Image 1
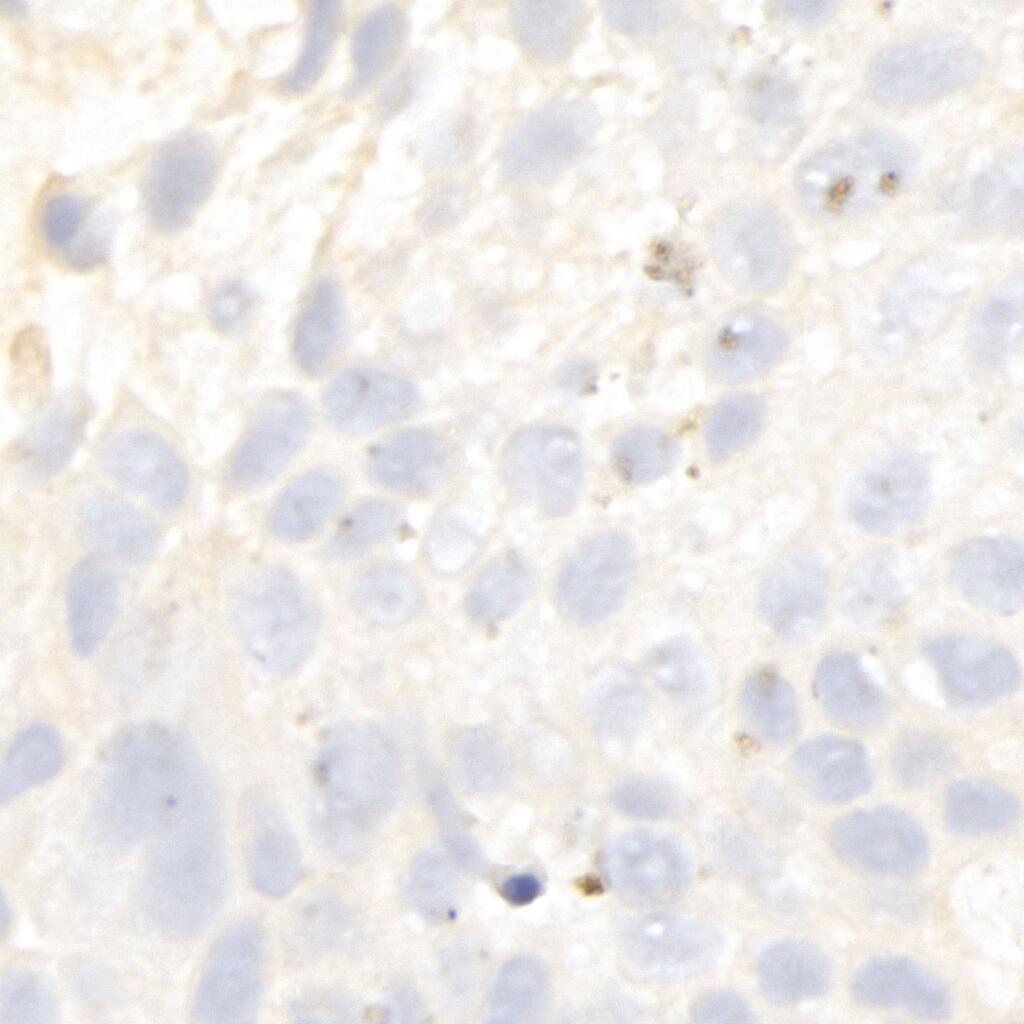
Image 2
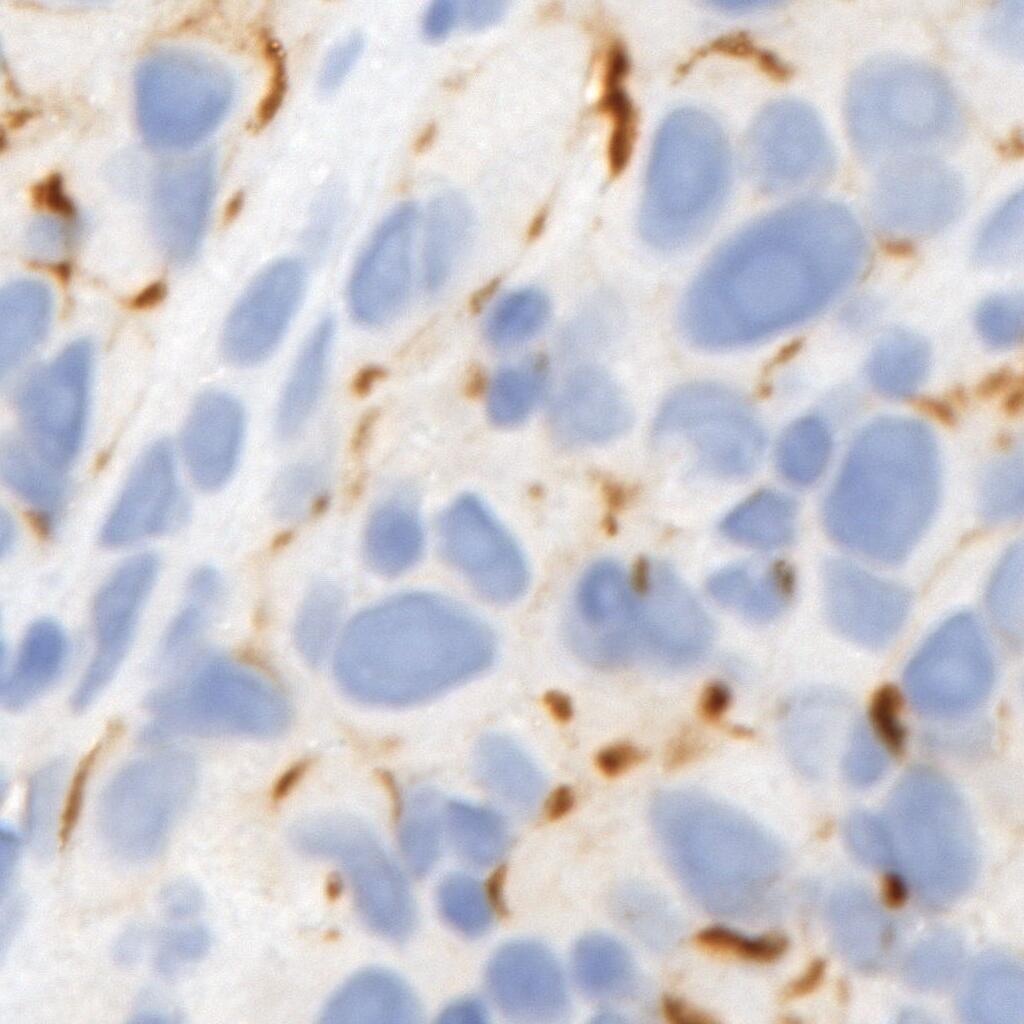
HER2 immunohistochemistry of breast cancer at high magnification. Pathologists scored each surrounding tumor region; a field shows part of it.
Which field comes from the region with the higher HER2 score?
The region of Image 2 (1+) scores higher than the region of Image 1 (0).
Image 1: negative.
Image 2: negative.